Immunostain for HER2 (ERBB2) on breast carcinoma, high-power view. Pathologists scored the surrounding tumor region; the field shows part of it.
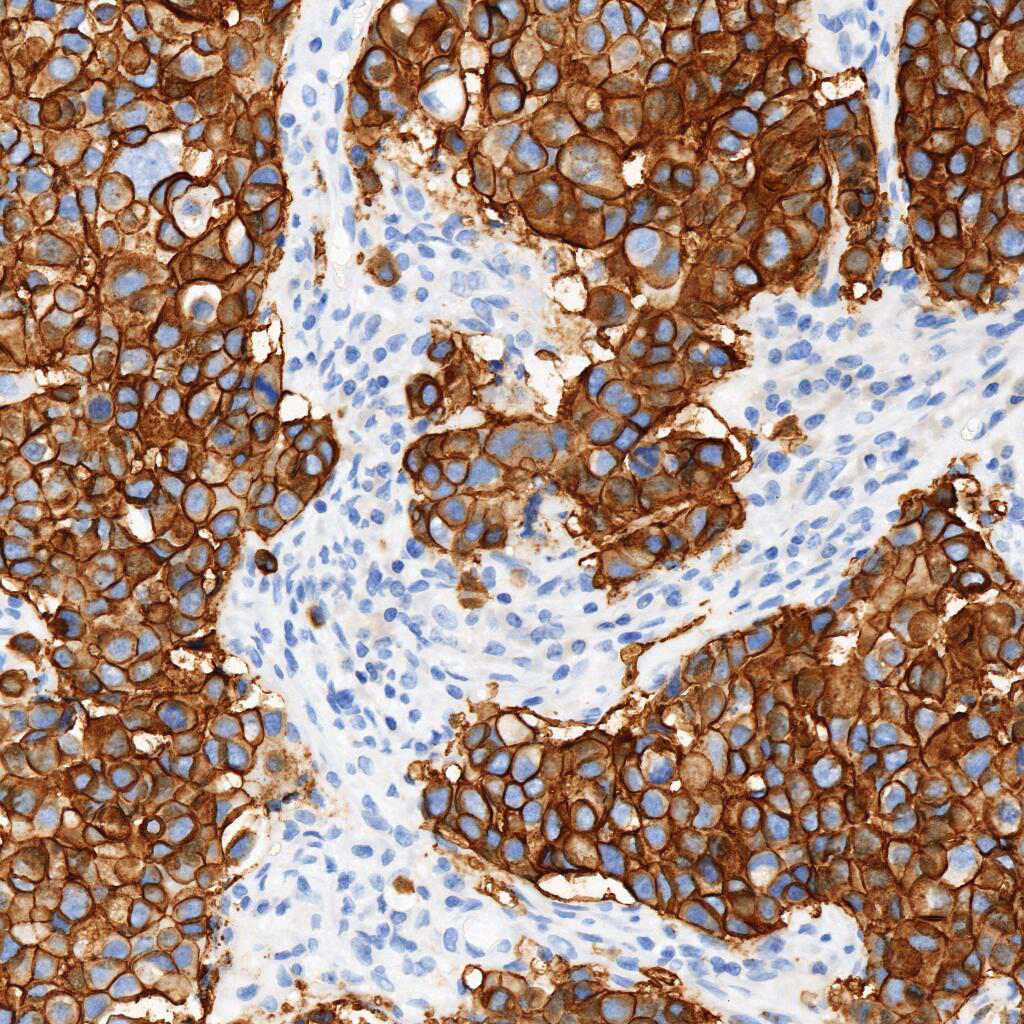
HER2 score of the region: 3+, positive.